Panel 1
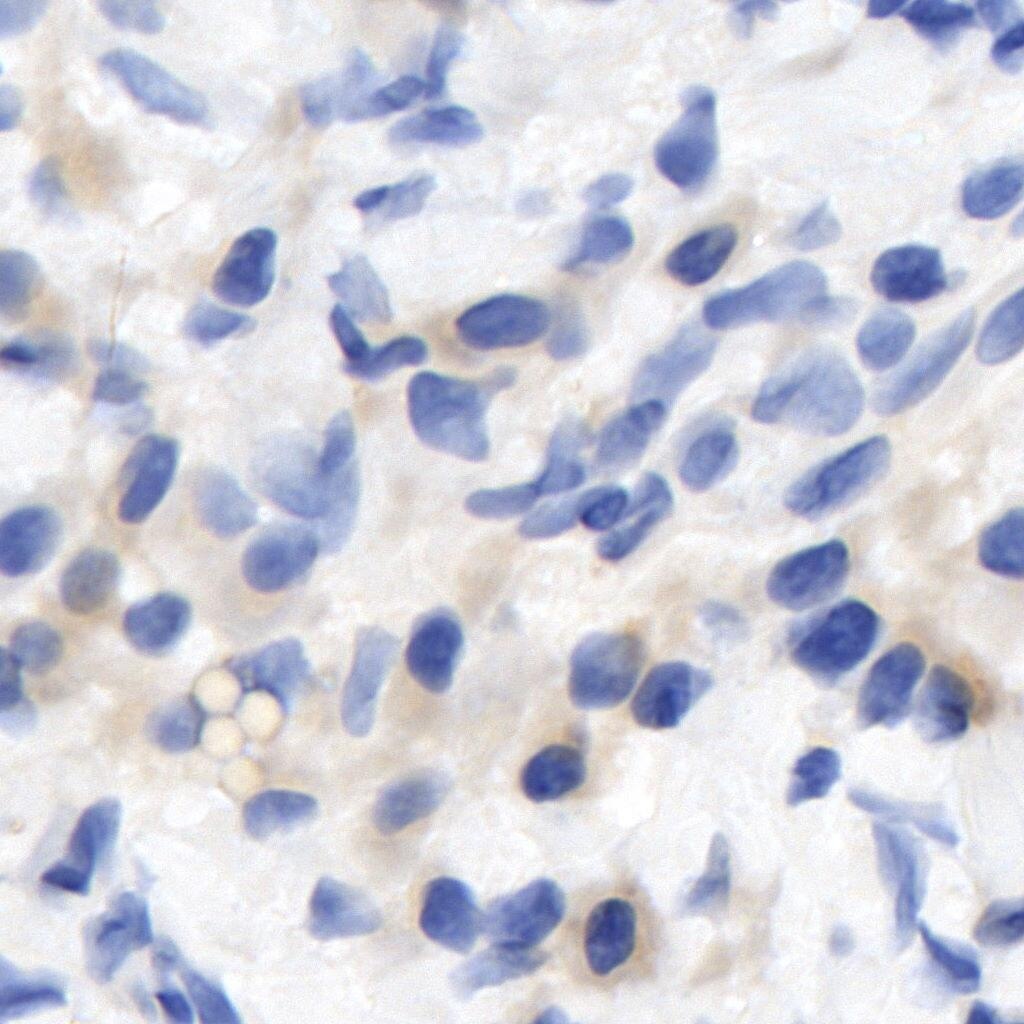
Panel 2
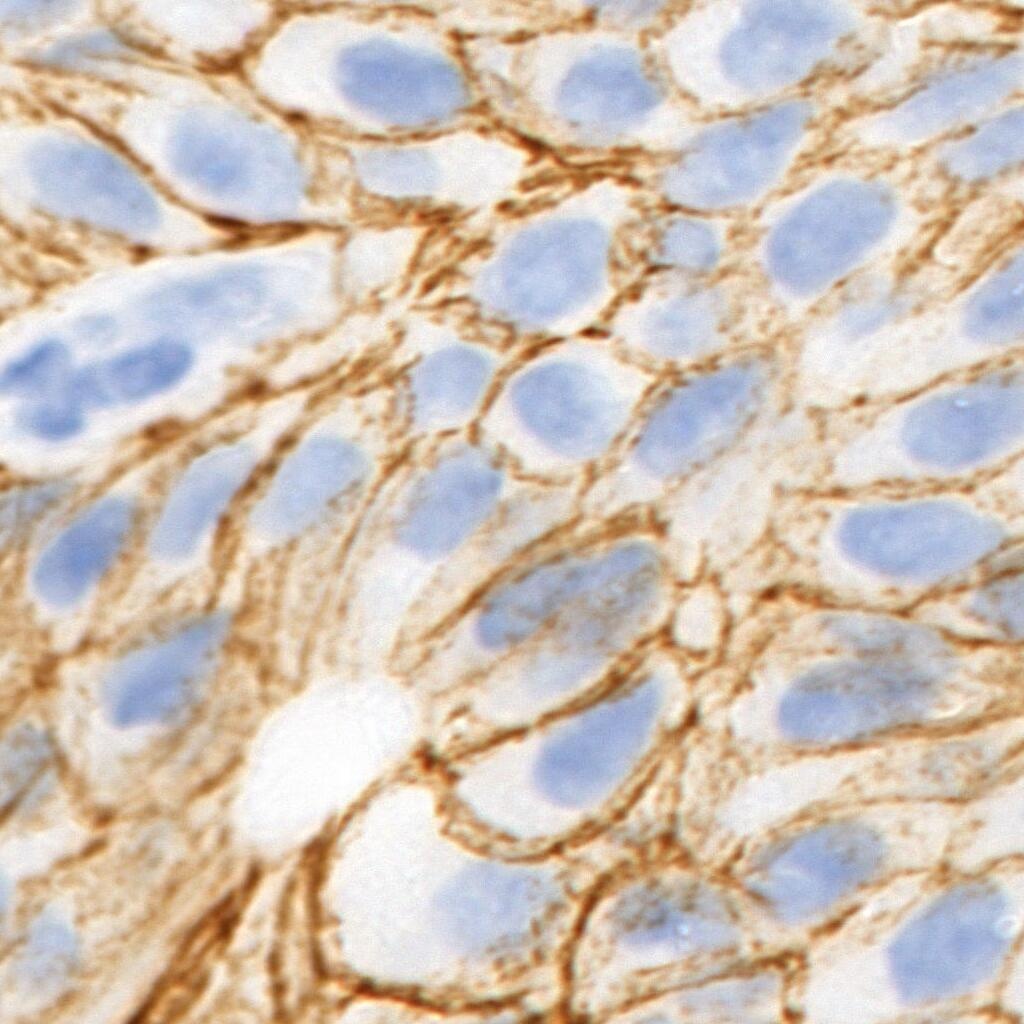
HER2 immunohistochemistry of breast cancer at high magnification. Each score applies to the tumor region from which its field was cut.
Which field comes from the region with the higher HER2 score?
The region of Panel 2 (2+) scores higher than the region of Panel 1 (0).
Panel 1: negative.
Panel 2: equivocal.